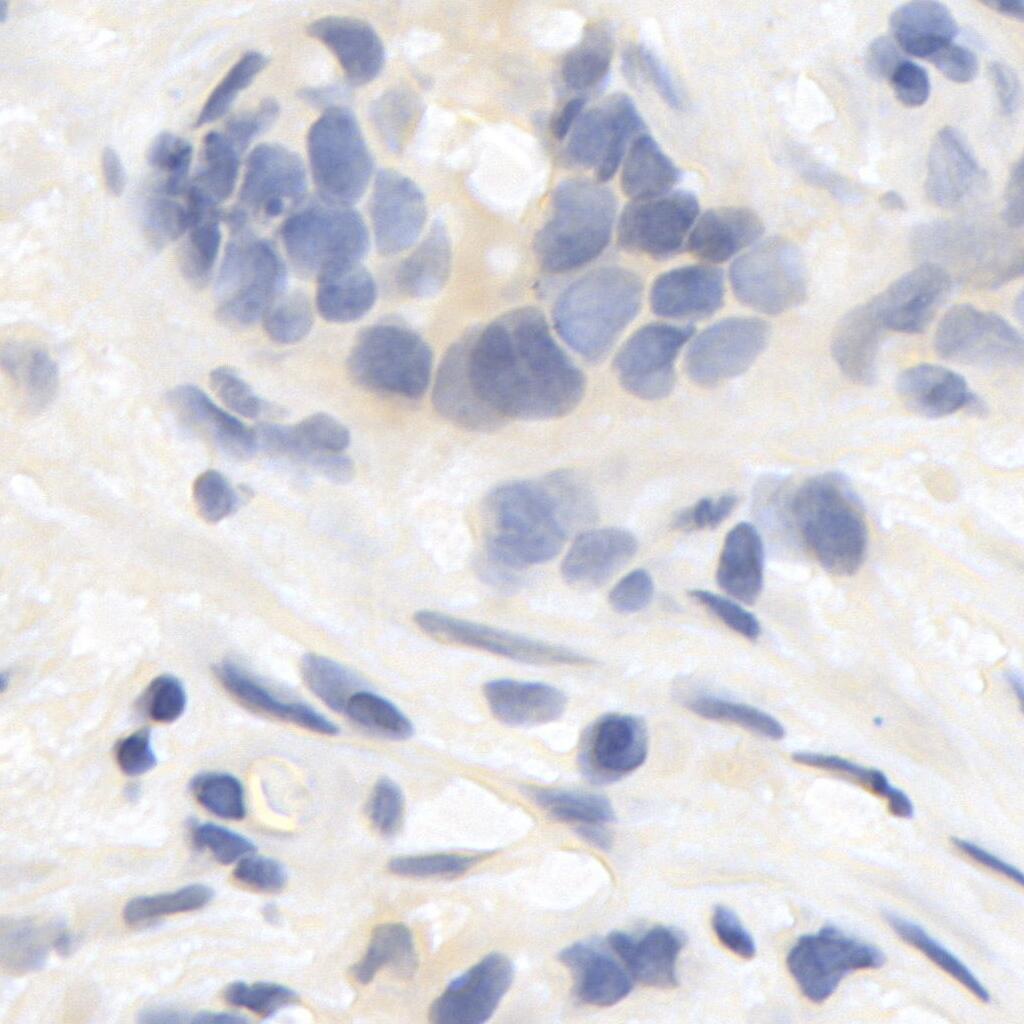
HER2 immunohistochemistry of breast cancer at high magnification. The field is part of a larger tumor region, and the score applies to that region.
HER2 score of the region: 0, negative.